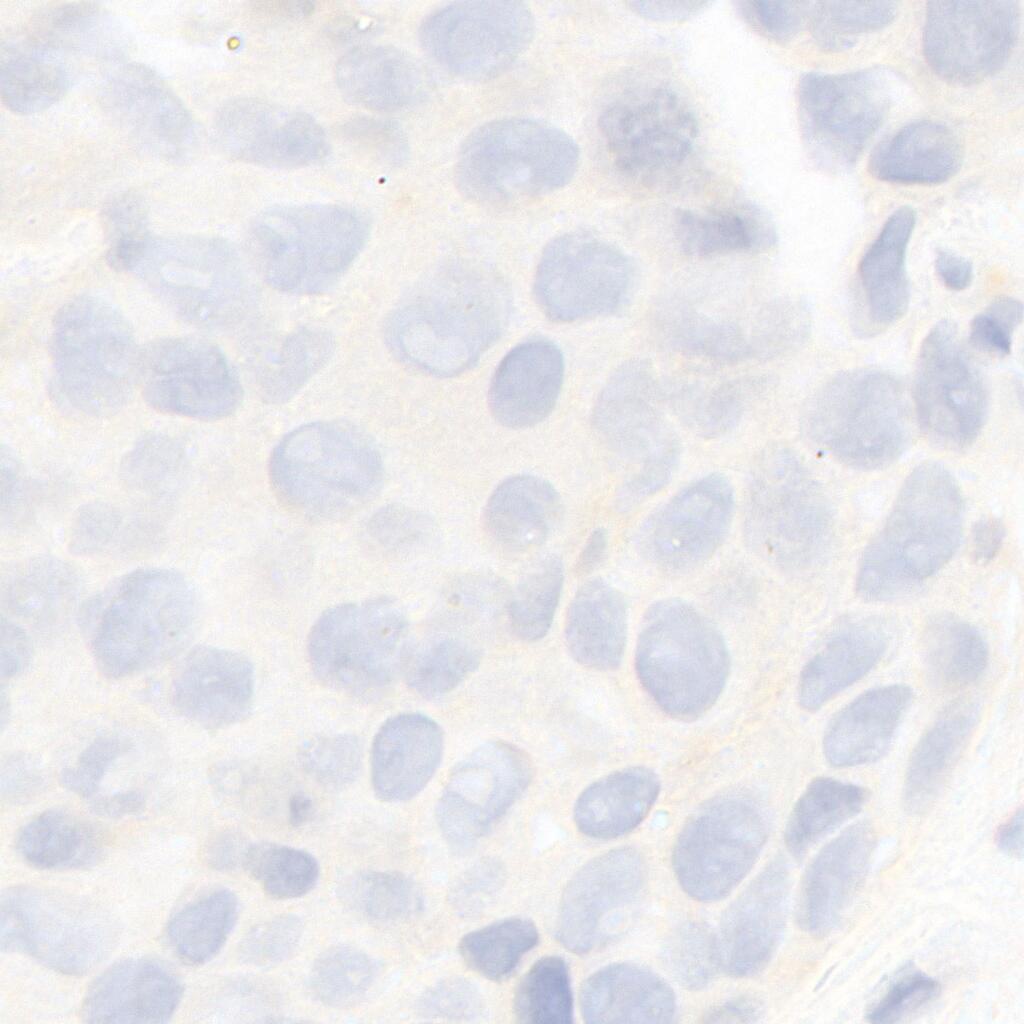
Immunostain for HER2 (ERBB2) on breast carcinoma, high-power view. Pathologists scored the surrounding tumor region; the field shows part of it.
Region's HER2 IHC score: 0 (negative).